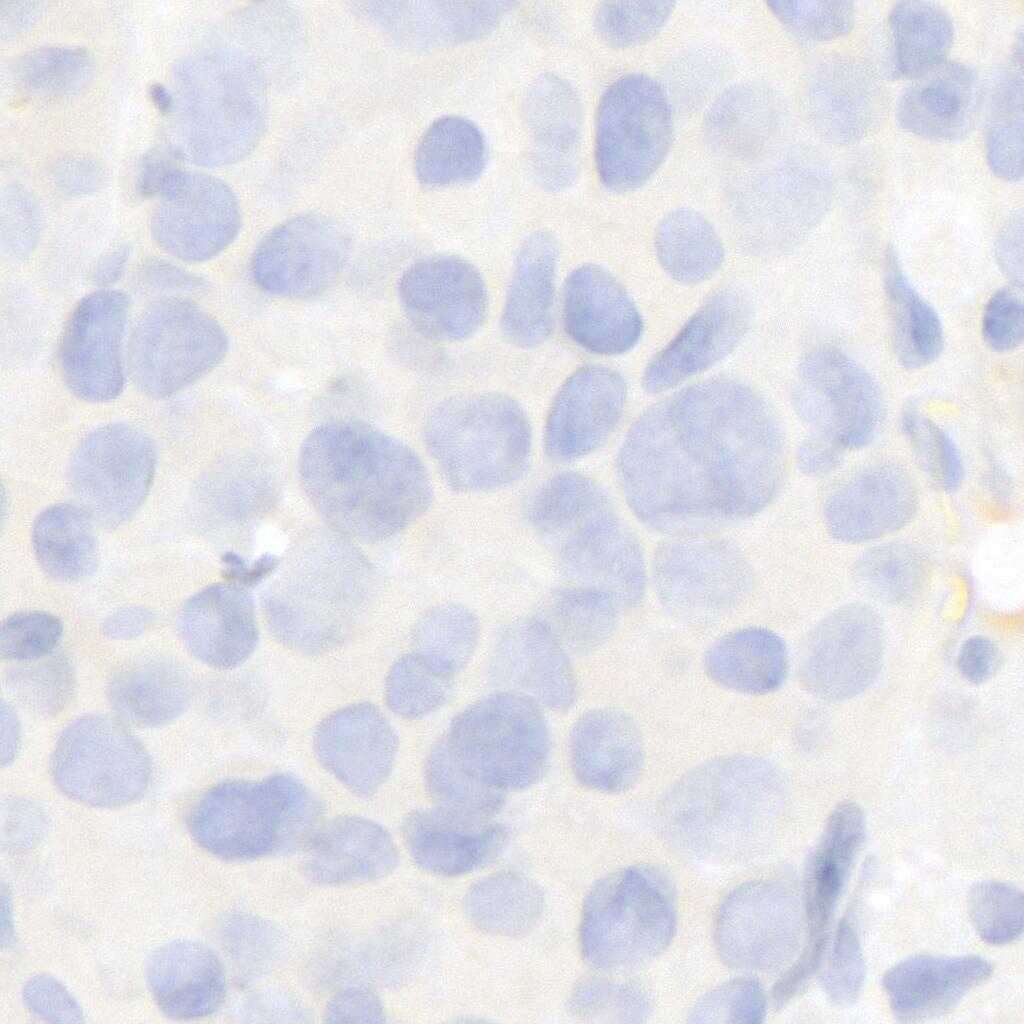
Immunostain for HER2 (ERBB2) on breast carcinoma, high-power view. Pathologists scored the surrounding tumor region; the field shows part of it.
HER2 score of the region: 0 (negative).